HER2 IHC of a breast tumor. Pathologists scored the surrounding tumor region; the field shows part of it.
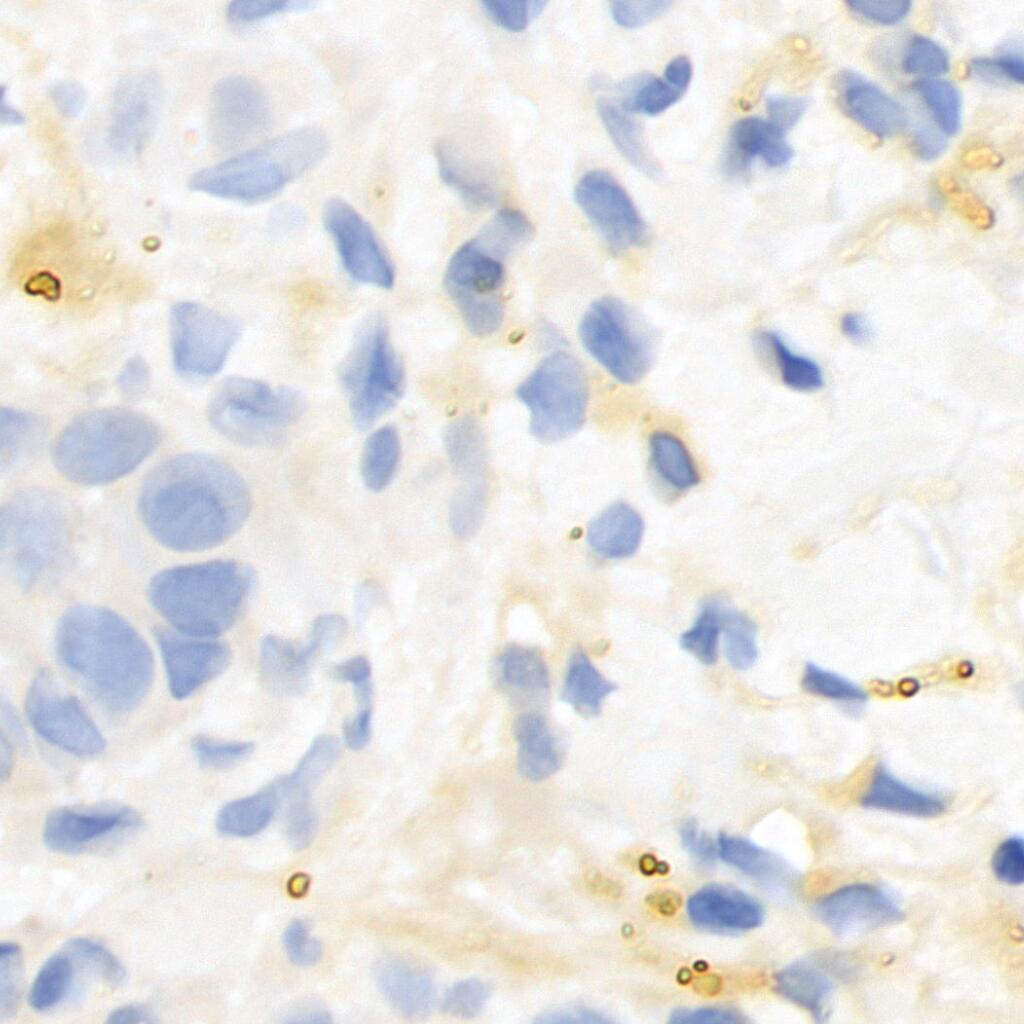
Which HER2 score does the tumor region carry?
Region's HER2 IHC score: 0 (negative).